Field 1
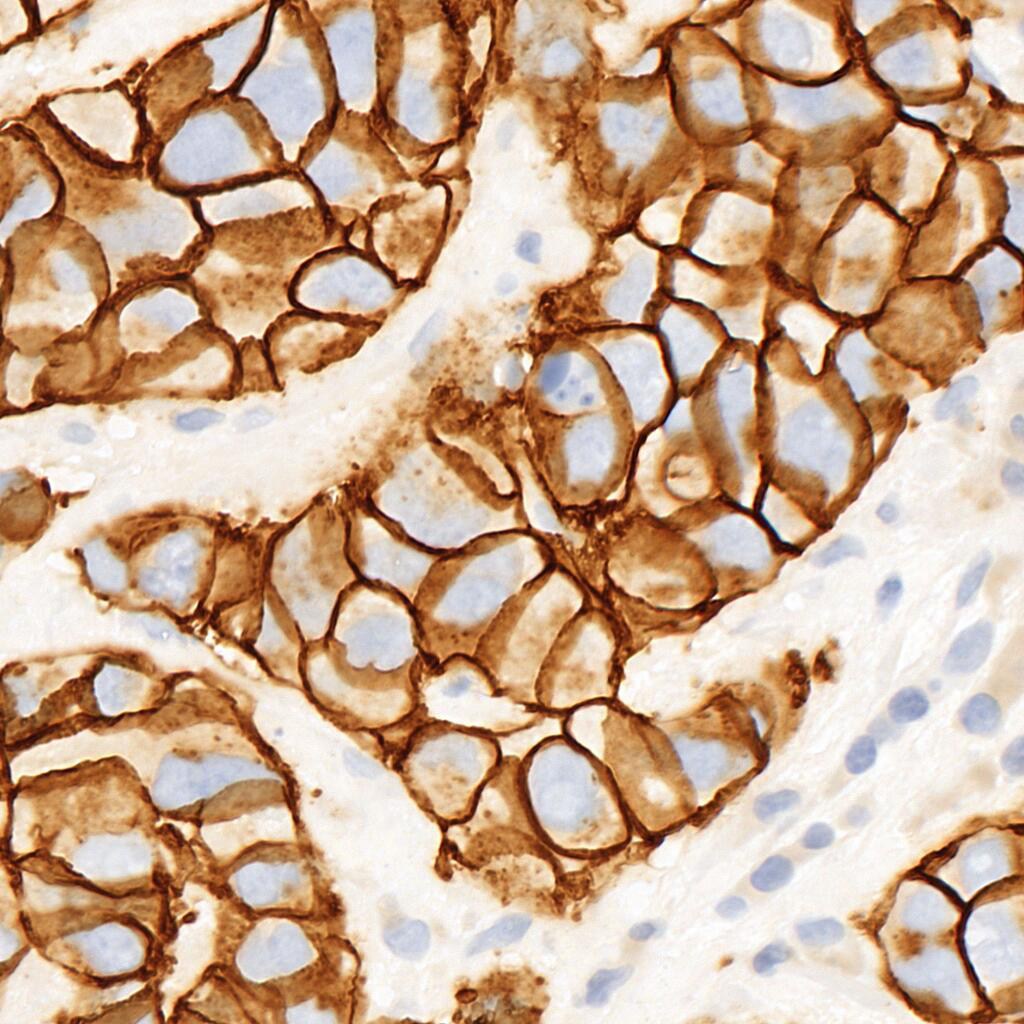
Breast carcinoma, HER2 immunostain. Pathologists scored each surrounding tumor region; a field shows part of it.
The region scores 3+, a score defined as intense, complete circumferential membrane staining in over 10% of tumor cells. The result is positive.
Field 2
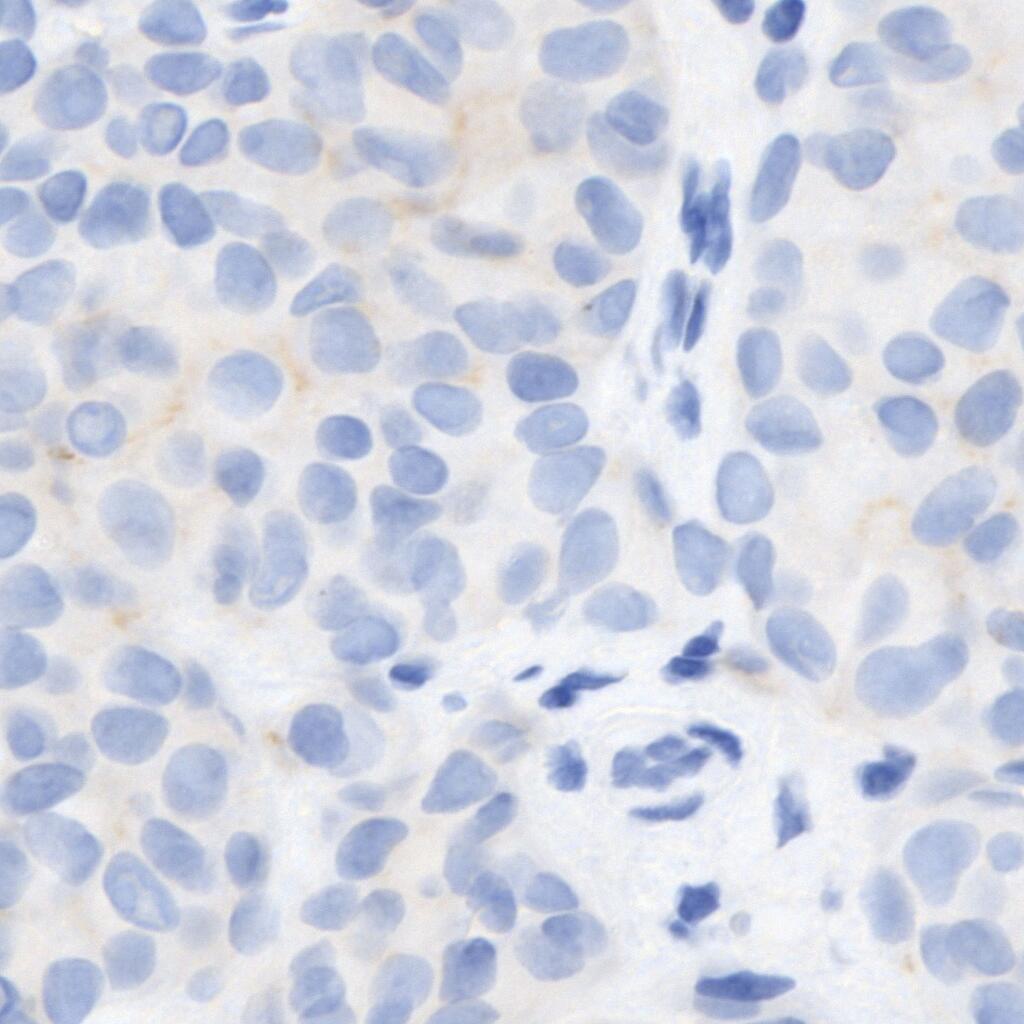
The region is negative for HER2 by immunohistochemistry (score 0).
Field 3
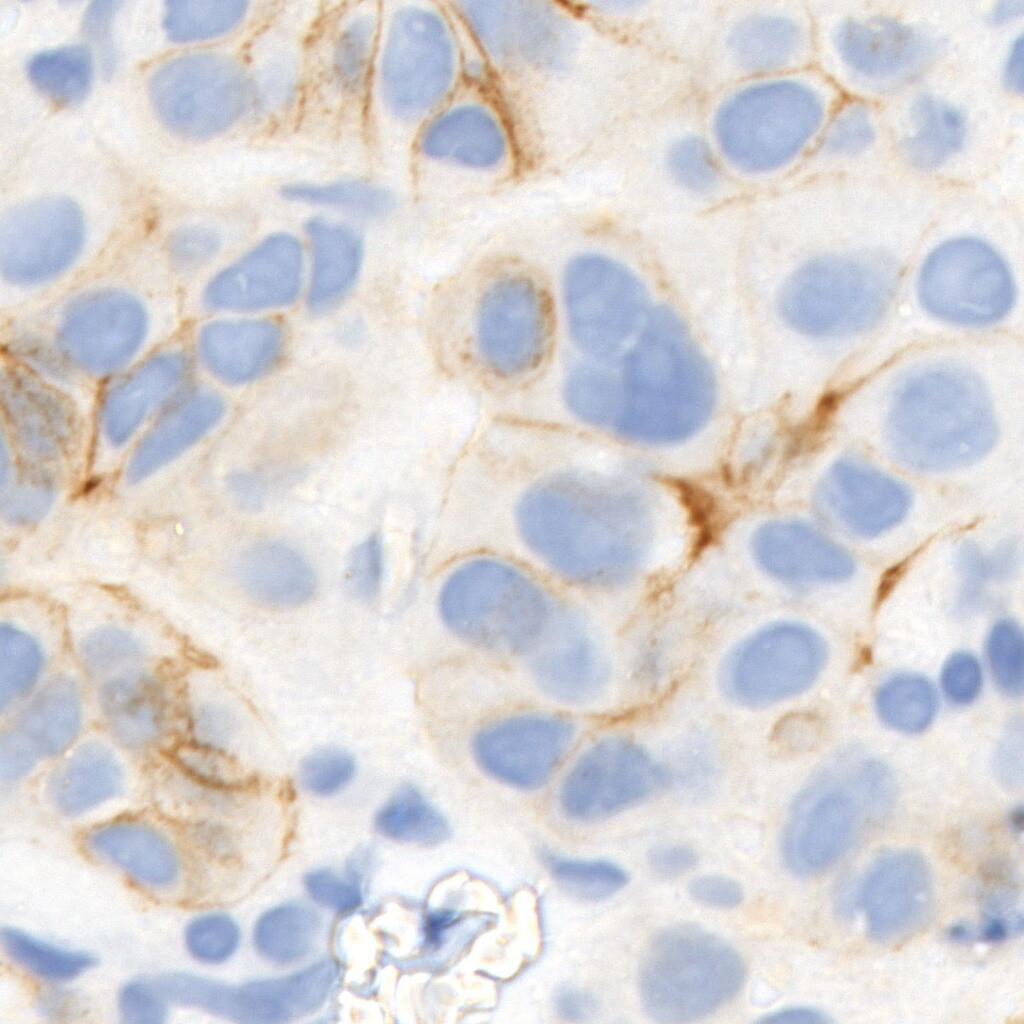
The region scores 1+, a score defined as faint or weak, incomplete membrane staining. The result is negative.